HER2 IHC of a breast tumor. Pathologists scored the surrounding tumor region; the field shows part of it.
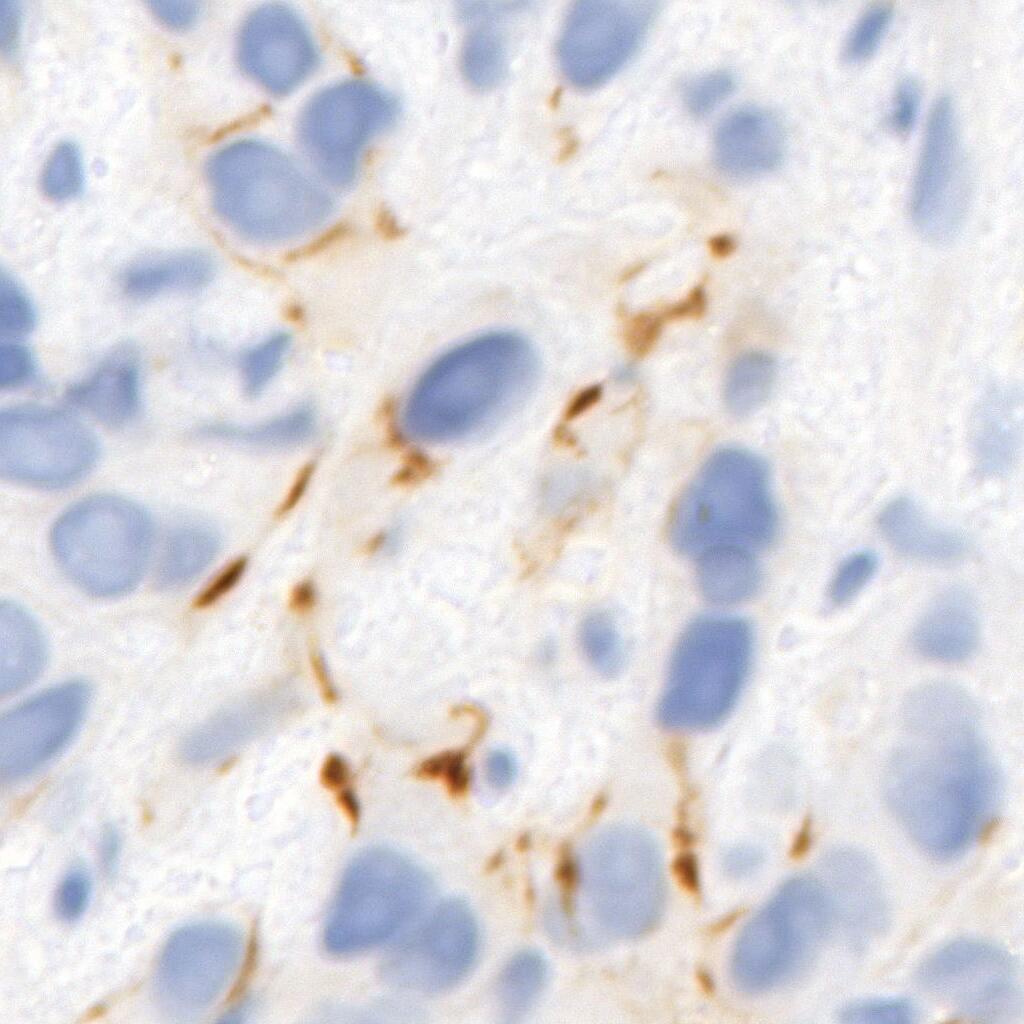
The region scores 1+, a score defined as faint or weak, incomplete membrane staining. The result is negative.